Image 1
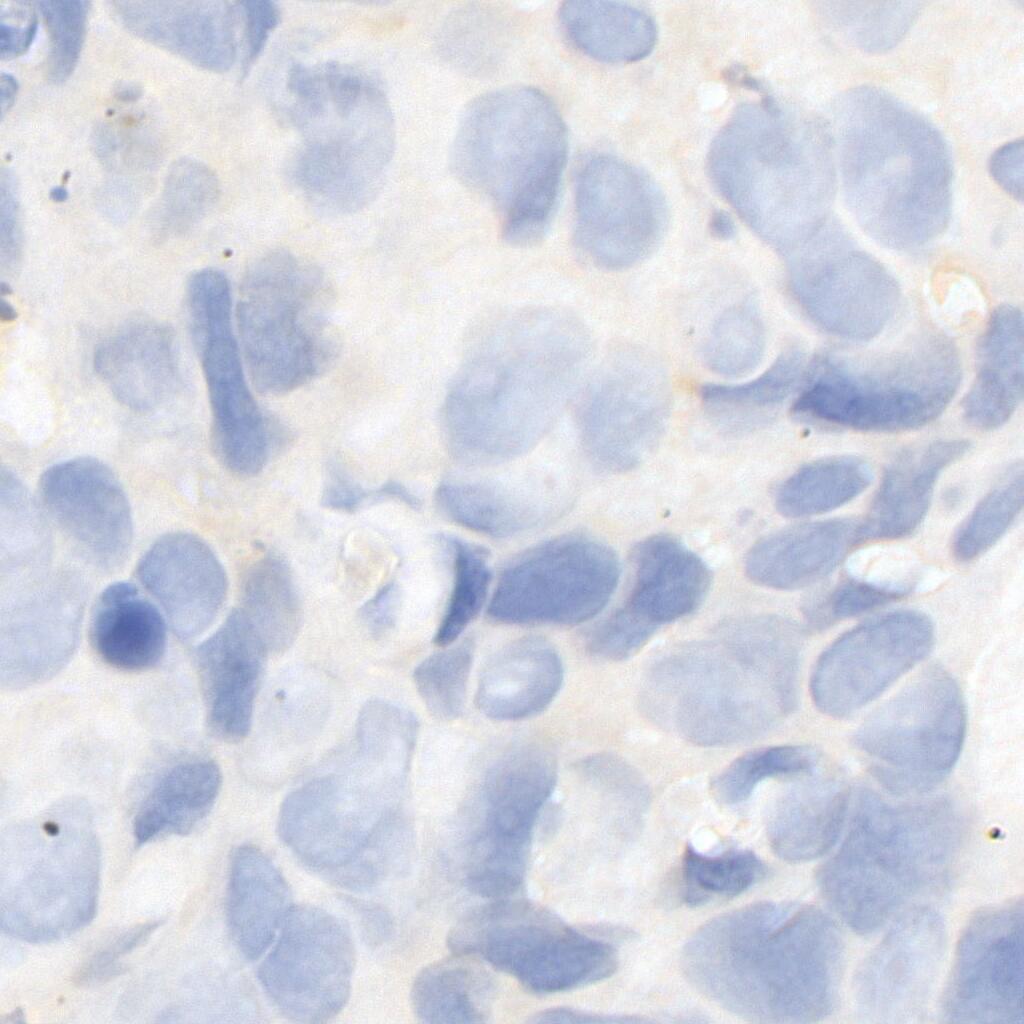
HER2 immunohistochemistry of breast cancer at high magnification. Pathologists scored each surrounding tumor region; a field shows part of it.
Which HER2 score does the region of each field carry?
The region is negative for HER2 by immunohistochemistry (score 0).
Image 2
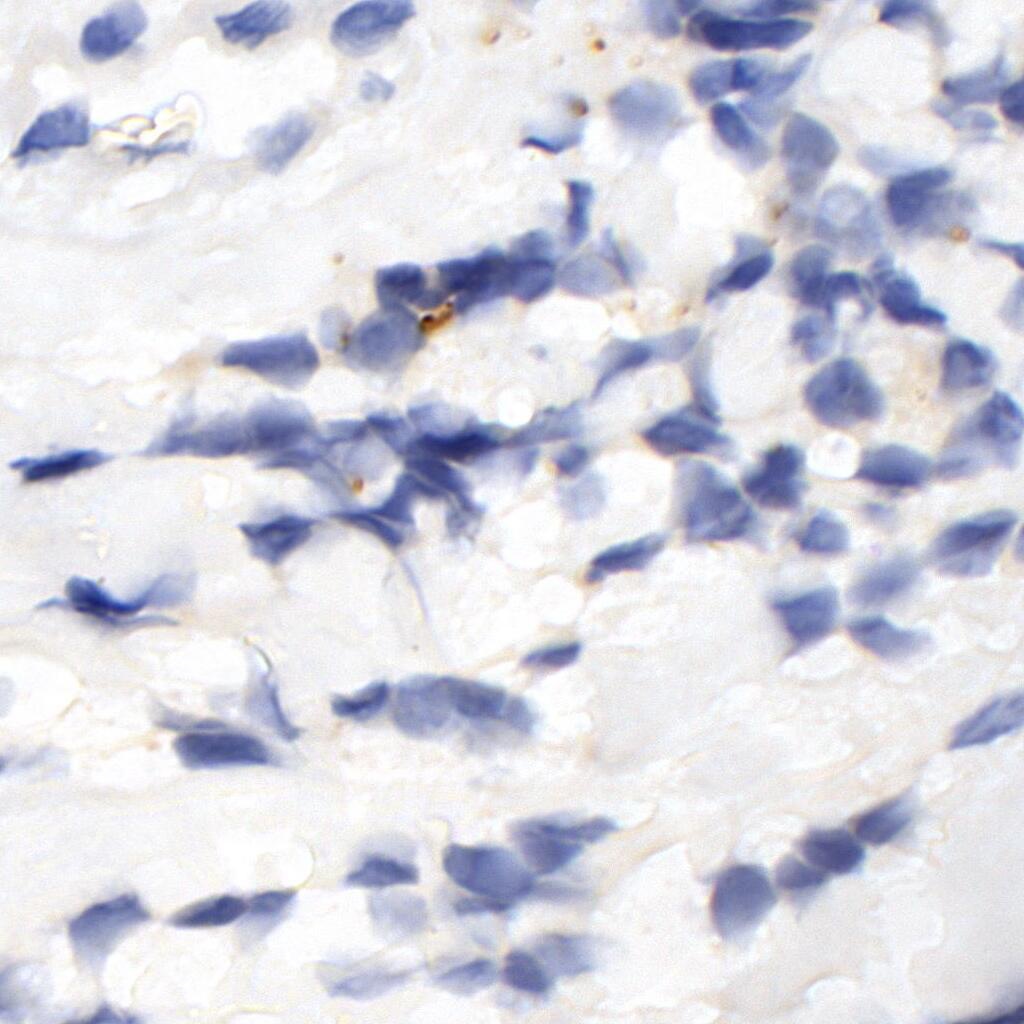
Region's HER2 IHC score: 0, negative.
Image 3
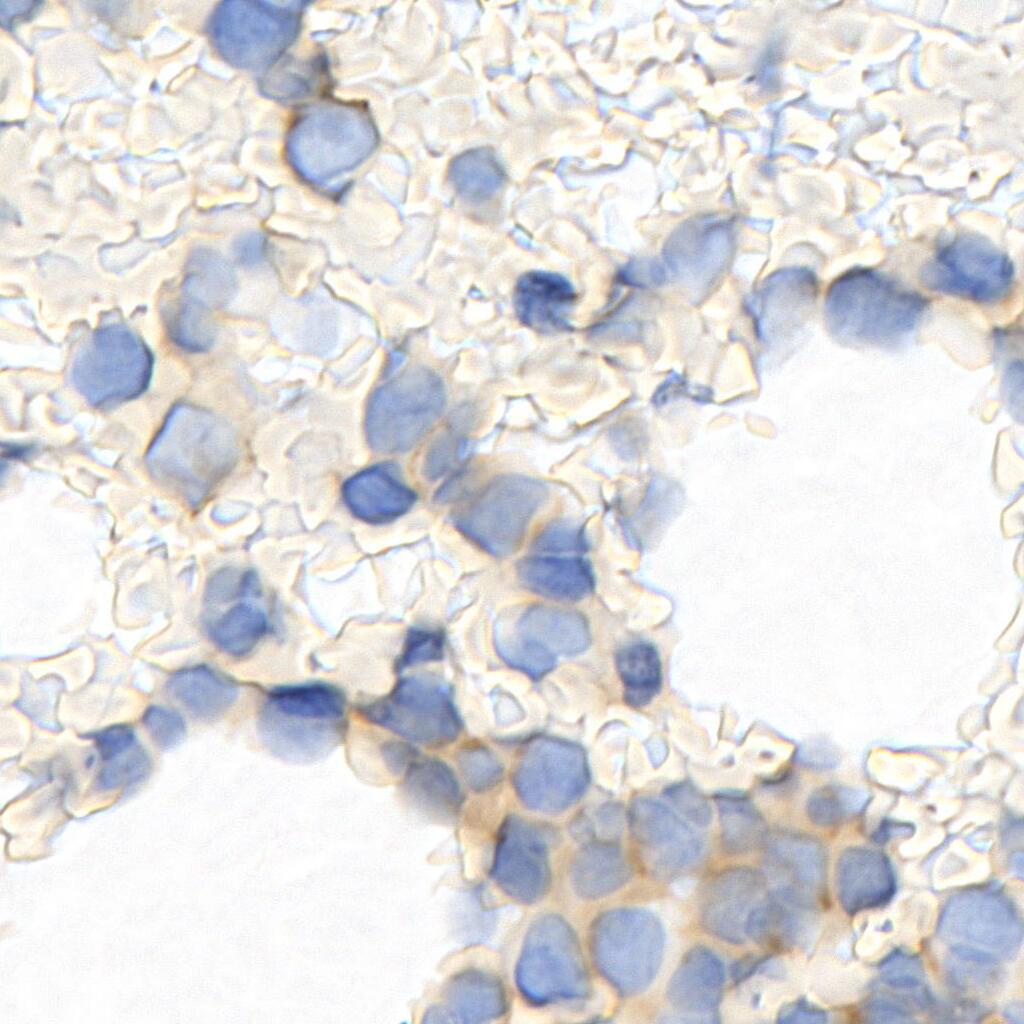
IHC score of the tumor region: 1+ (negative).
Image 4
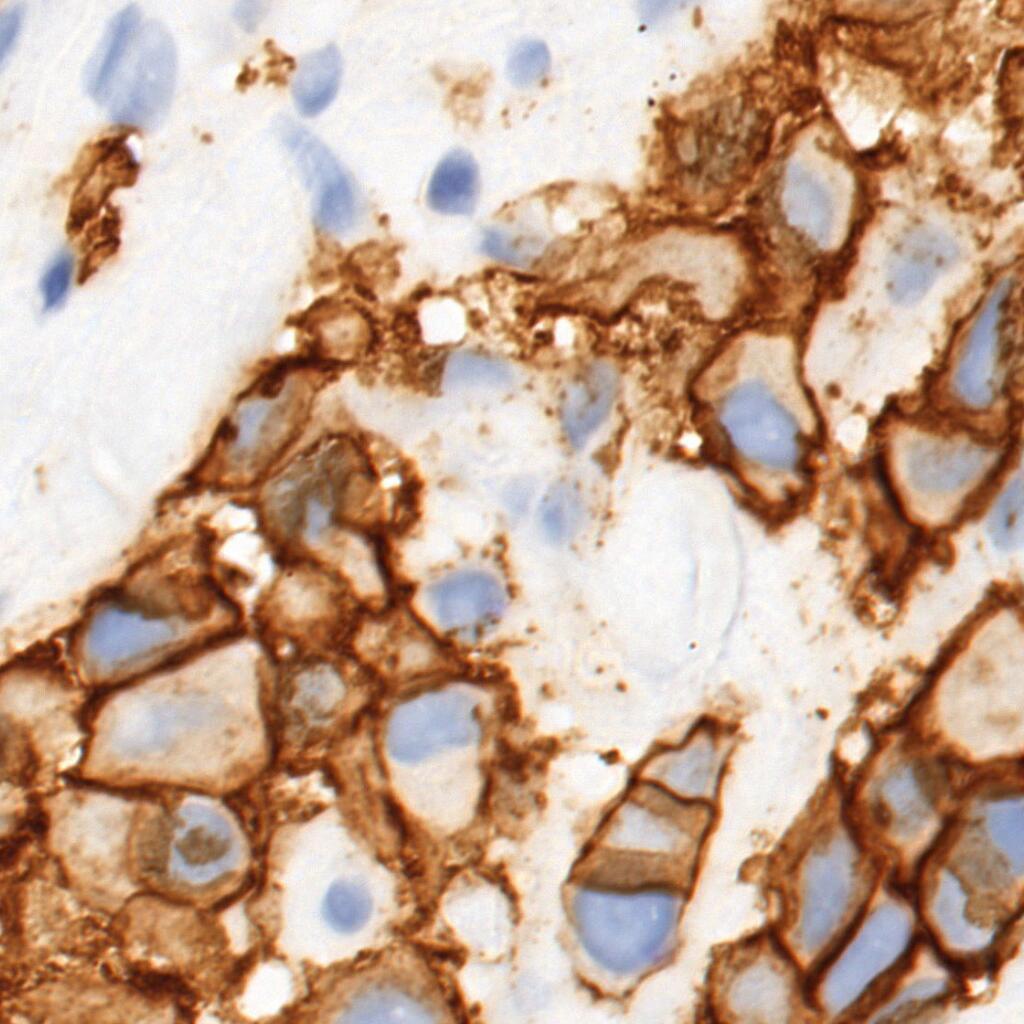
The region is positive for HER2 by immunohistochemistry (score 3+).